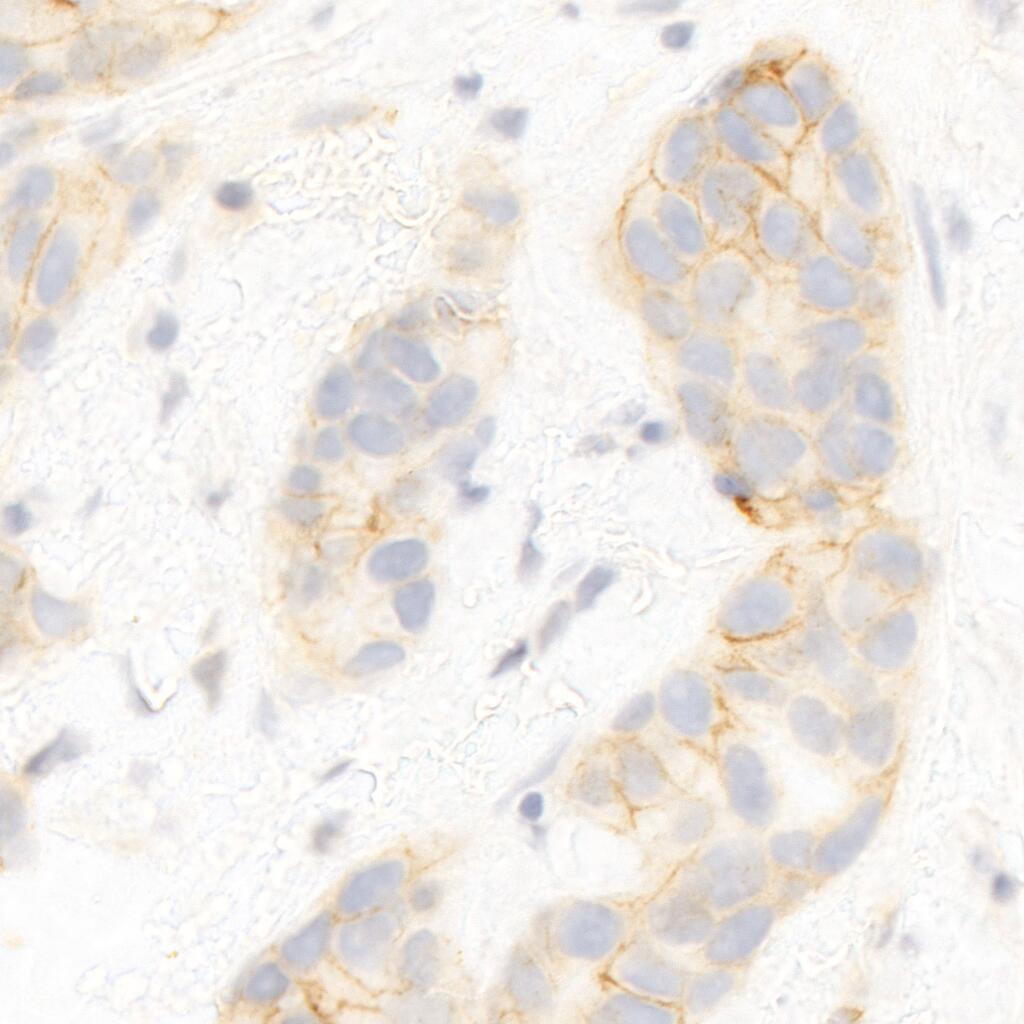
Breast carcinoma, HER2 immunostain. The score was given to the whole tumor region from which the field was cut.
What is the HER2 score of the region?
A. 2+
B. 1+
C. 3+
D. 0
B. 1+